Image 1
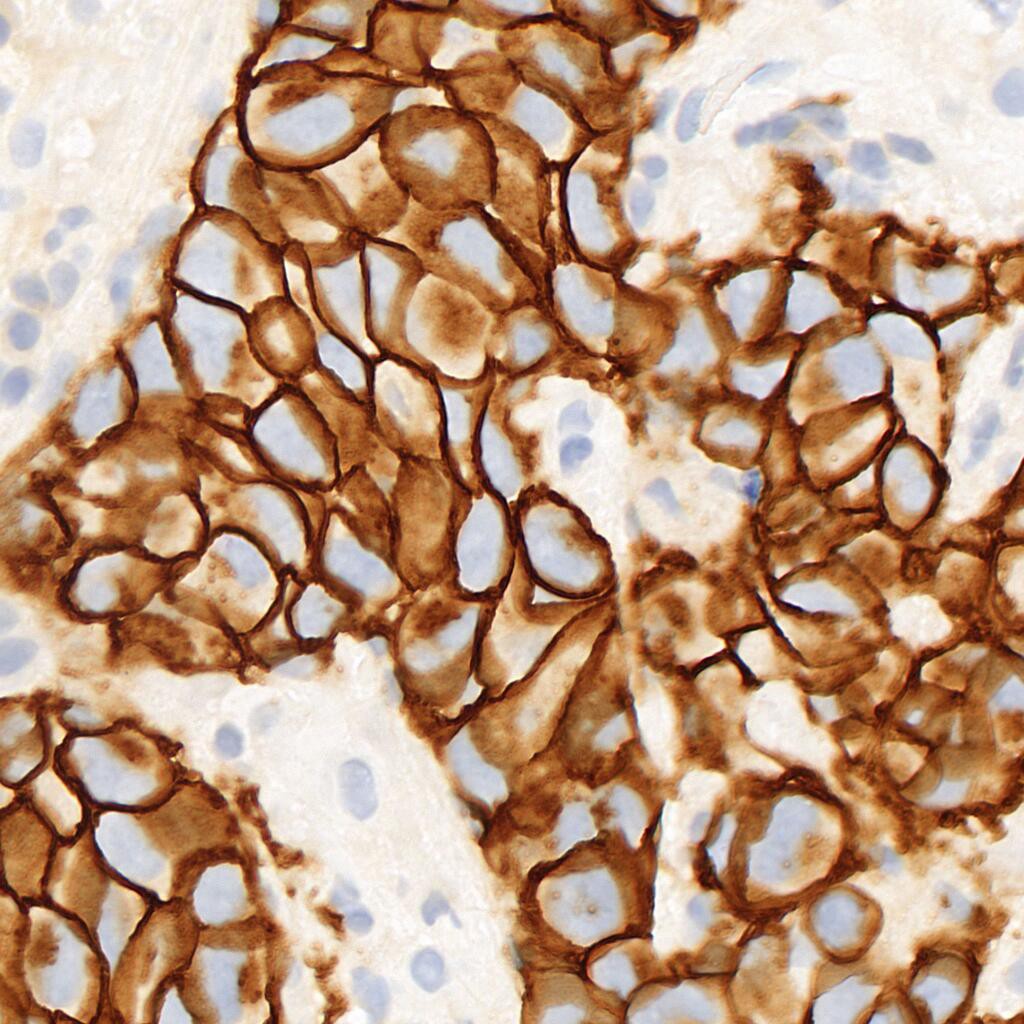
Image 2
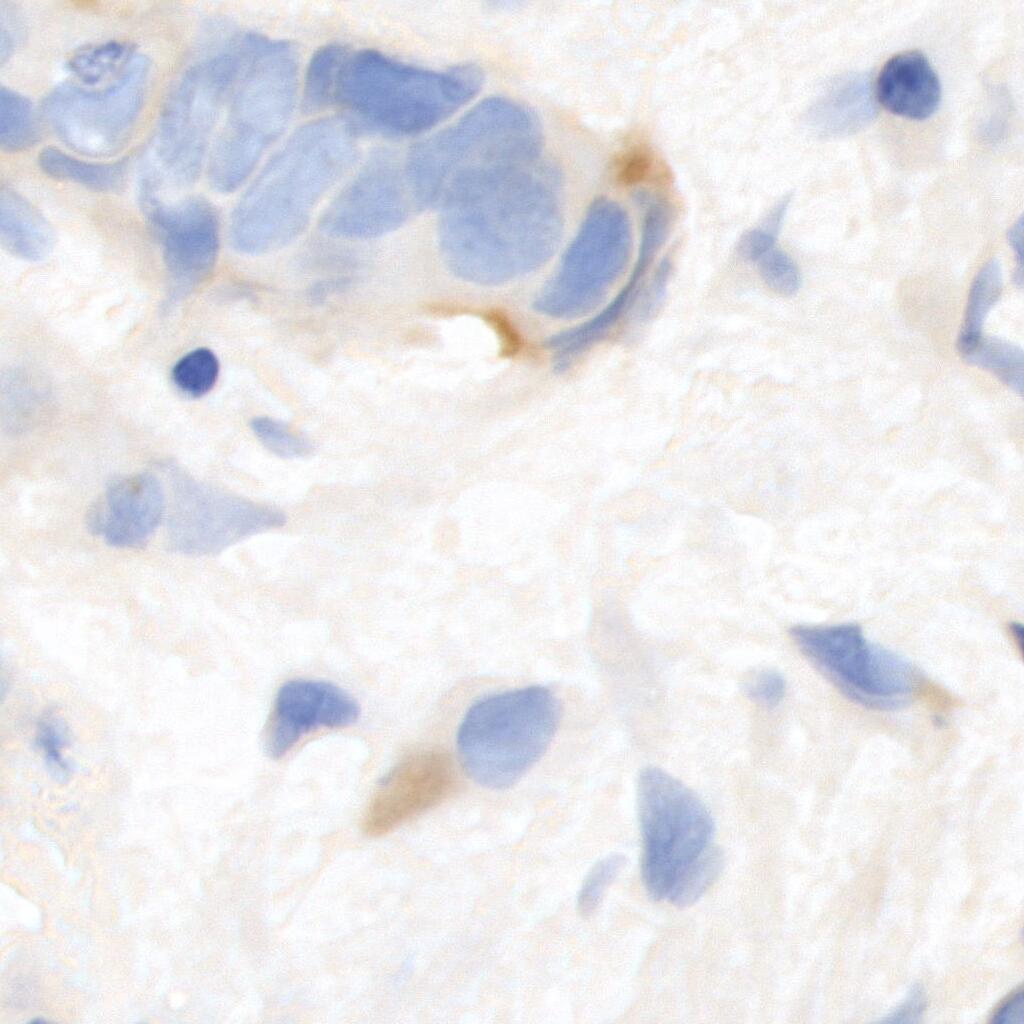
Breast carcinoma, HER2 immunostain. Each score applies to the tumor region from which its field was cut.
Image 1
{"region_her2_score": "3+", "interpretation": "positive"}
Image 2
{"region_her2_ihc_score": "1+", "interpretation": "negative"}